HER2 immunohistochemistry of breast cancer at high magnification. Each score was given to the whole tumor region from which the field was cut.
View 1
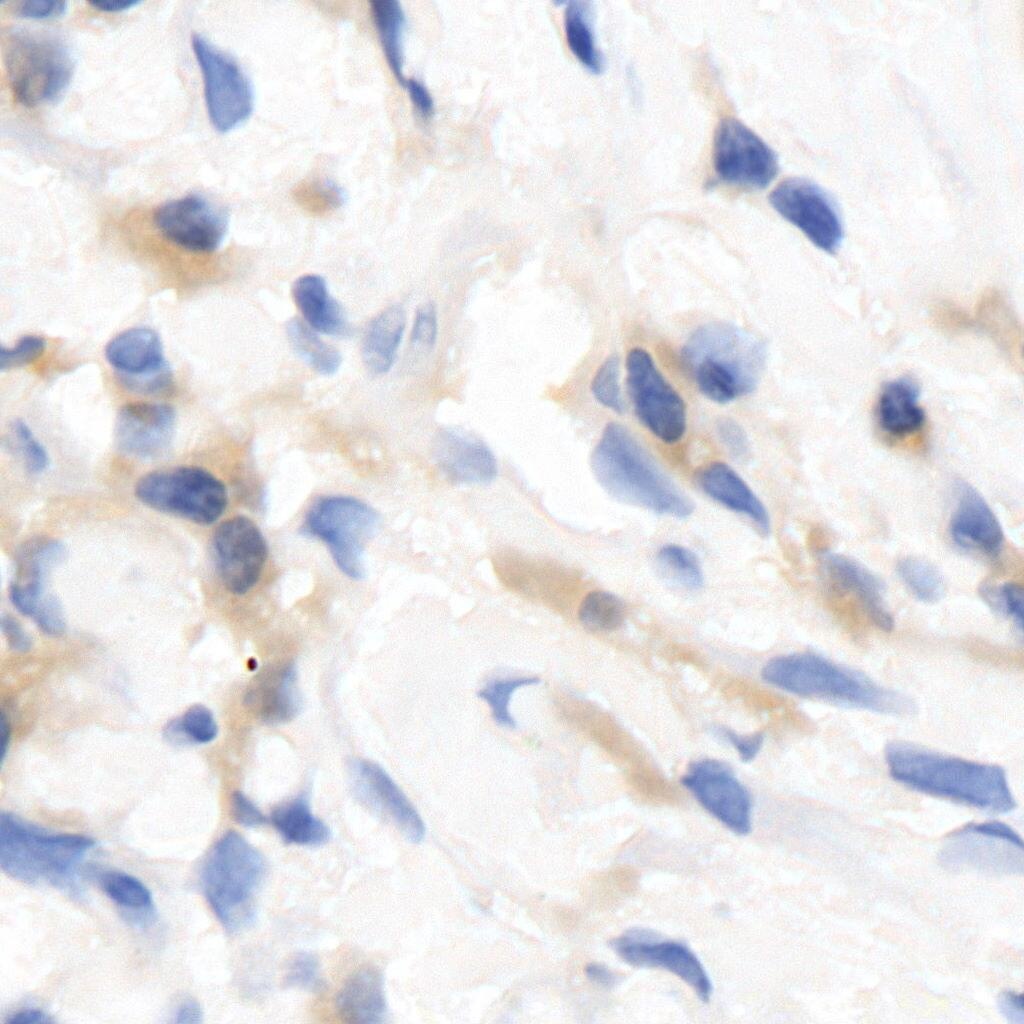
The region scores 0, which is negative.
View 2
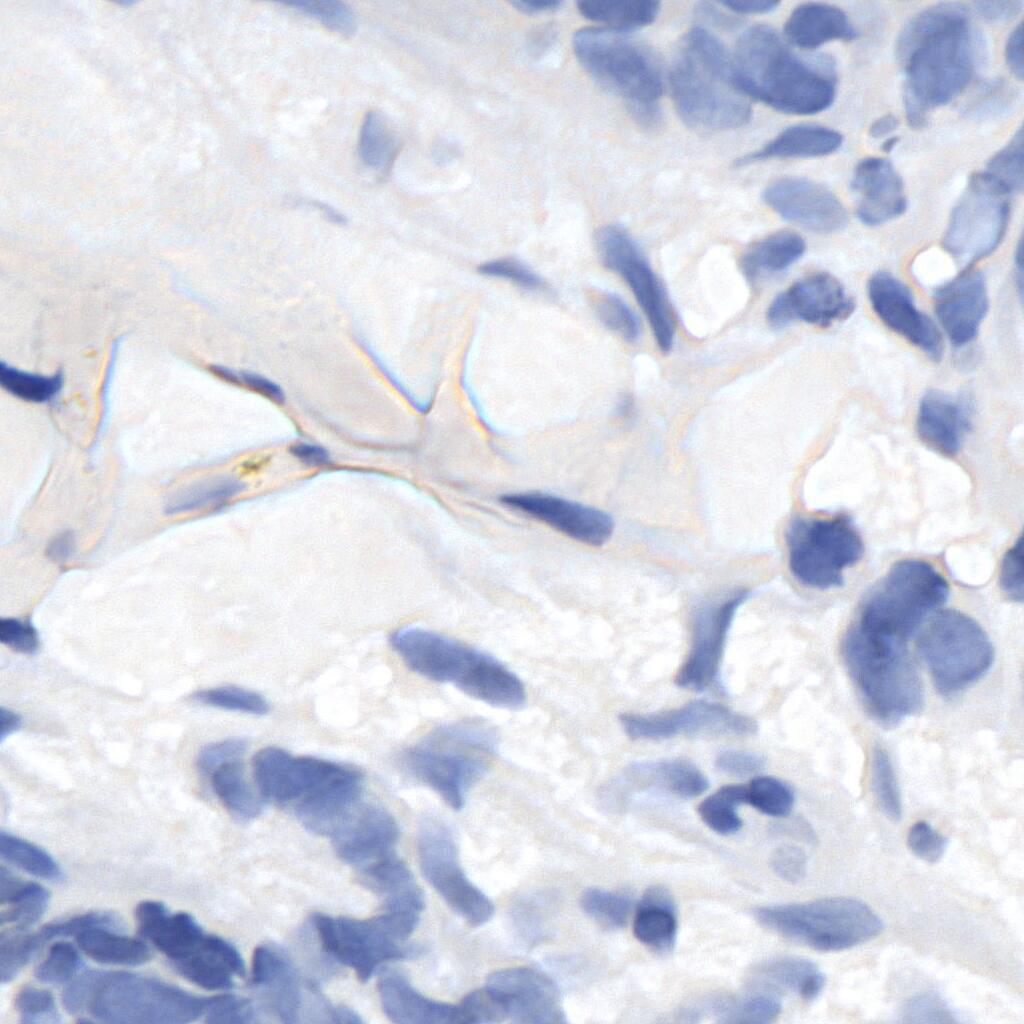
IHC score of the tumor region: 0 (negative).
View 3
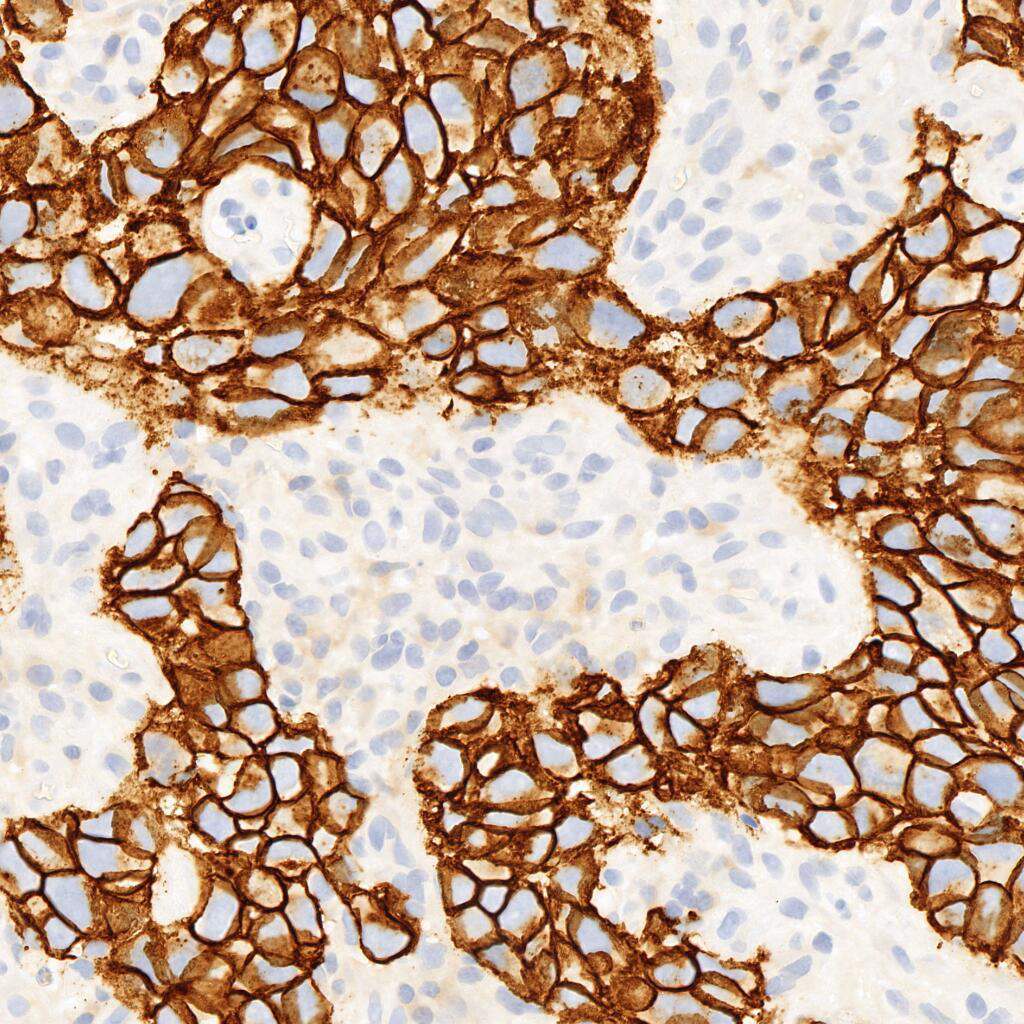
The region scores 3+, which is positive.